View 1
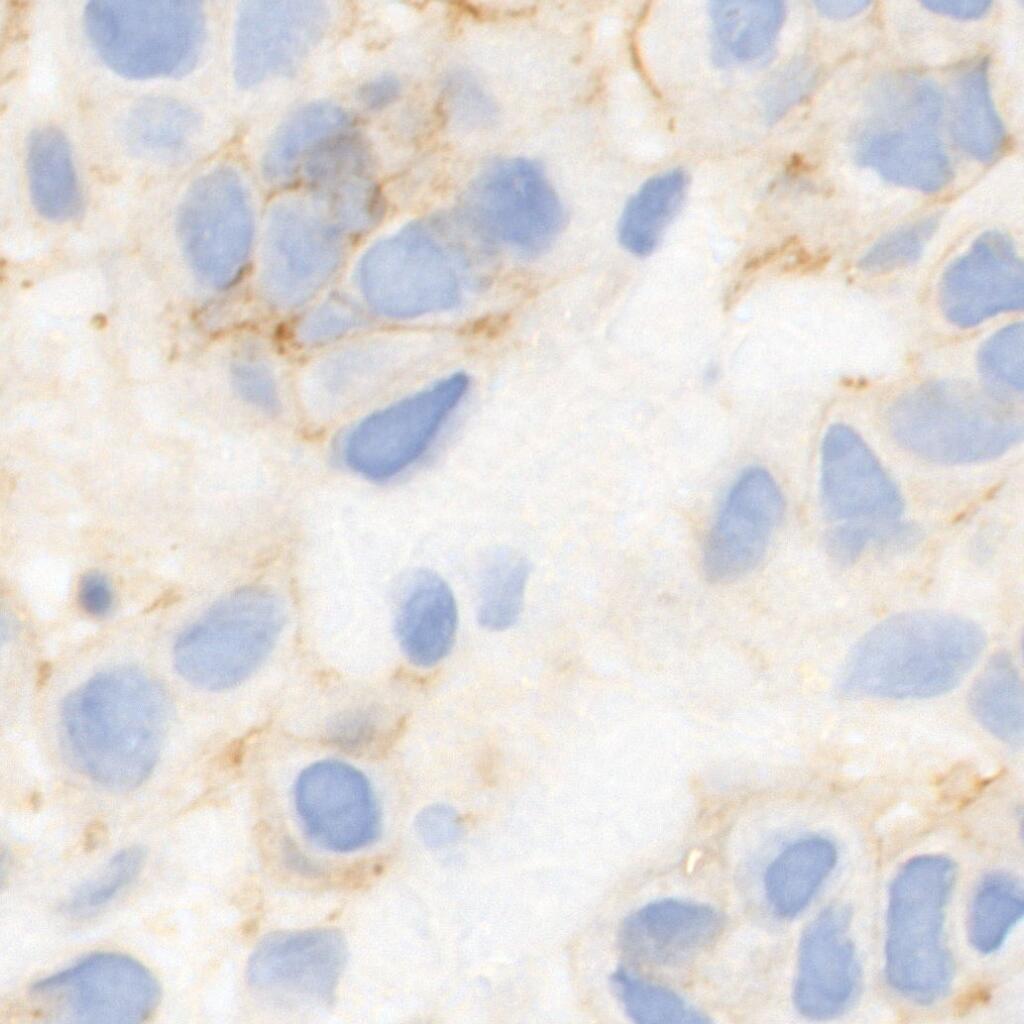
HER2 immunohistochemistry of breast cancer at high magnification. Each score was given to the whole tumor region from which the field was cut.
Region's HER2 IHC score: 1+
Interpretation: negative
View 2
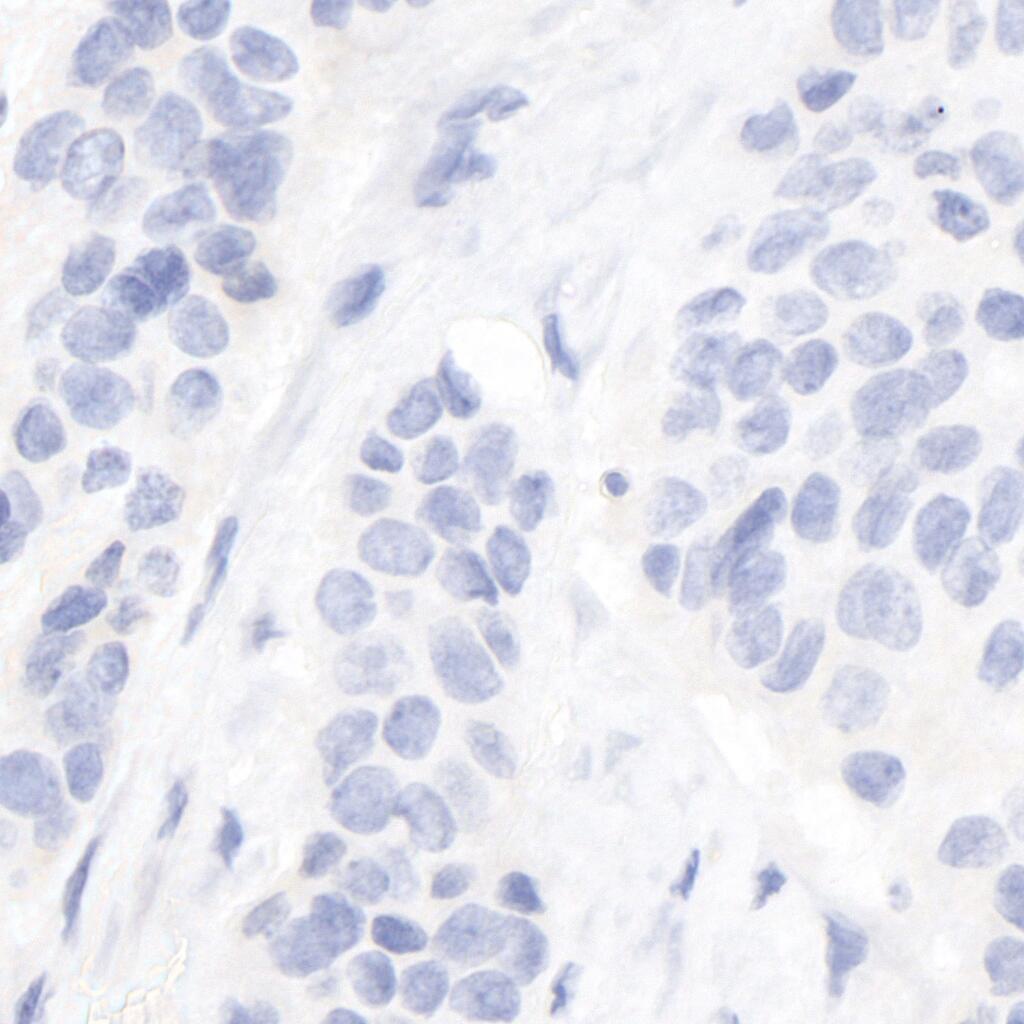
IHC score of the tumor region: 0
Interpretation: negative
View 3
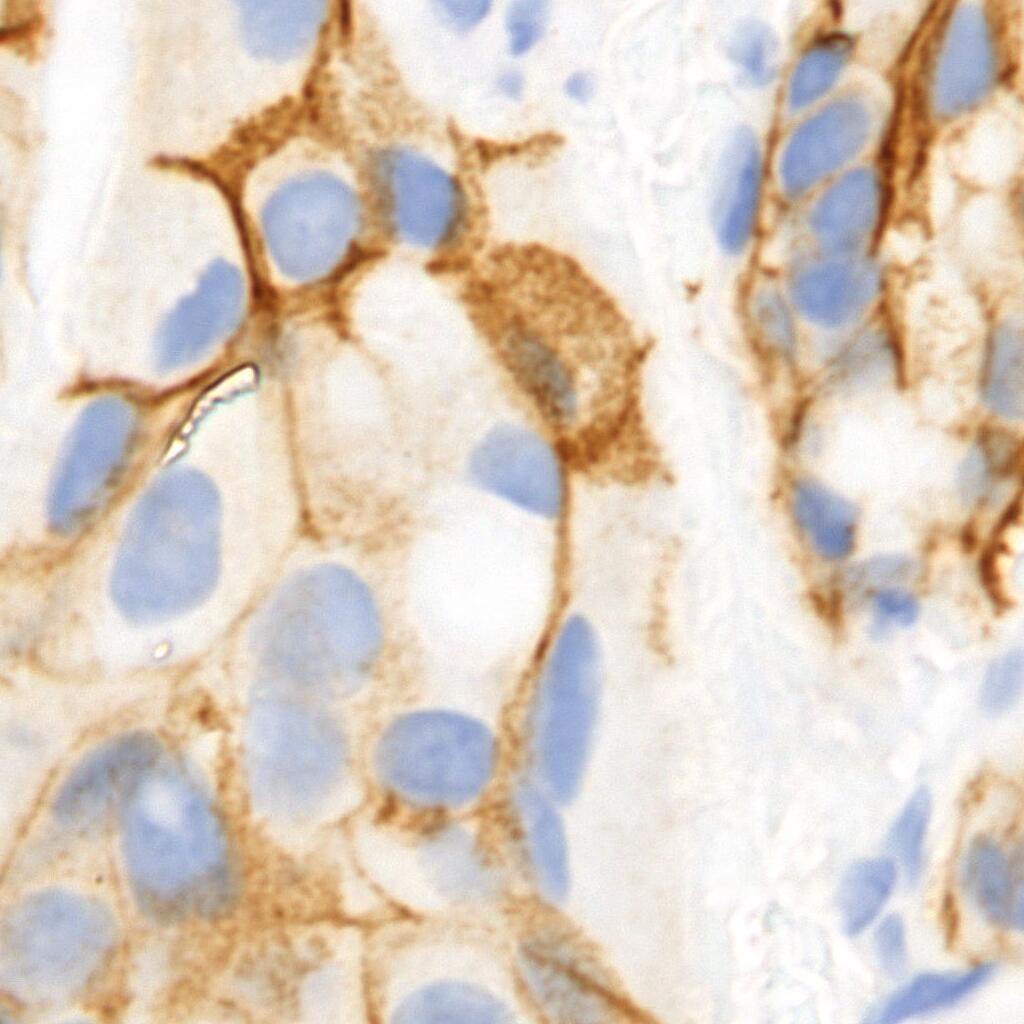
HER2 score of the region: 2+
Interpretation: equivocal
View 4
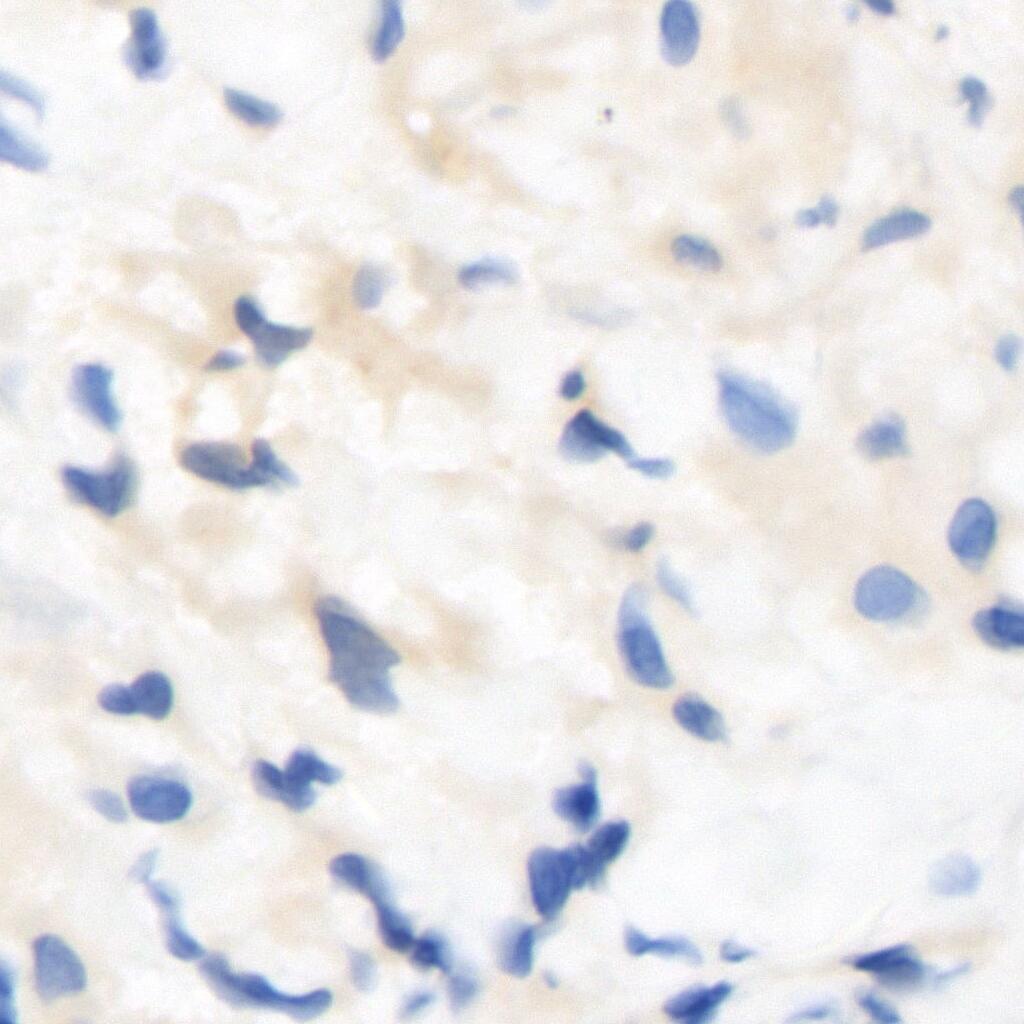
Region's HER2 IHC score: 0
Interpretation: negative